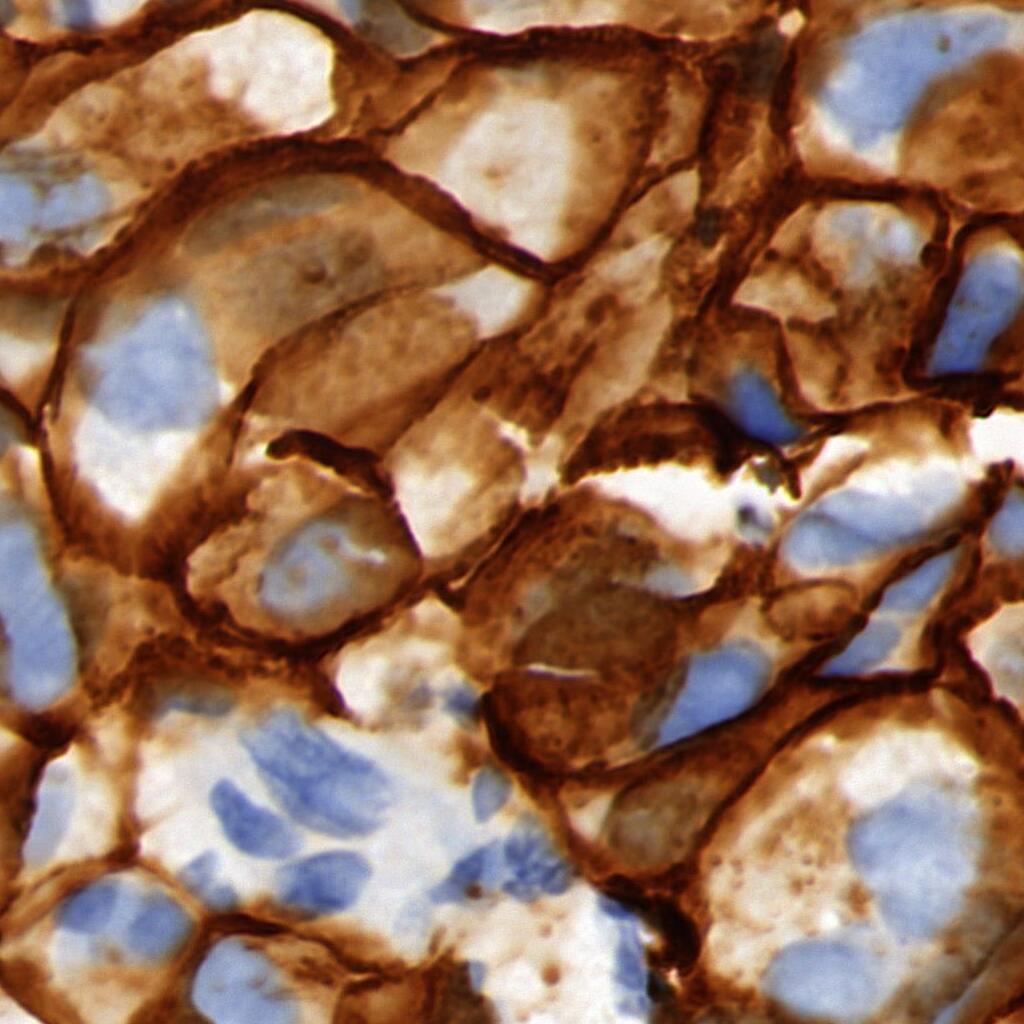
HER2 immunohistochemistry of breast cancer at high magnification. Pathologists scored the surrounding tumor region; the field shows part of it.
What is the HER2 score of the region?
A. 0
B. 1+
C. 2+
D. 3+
D. 3+